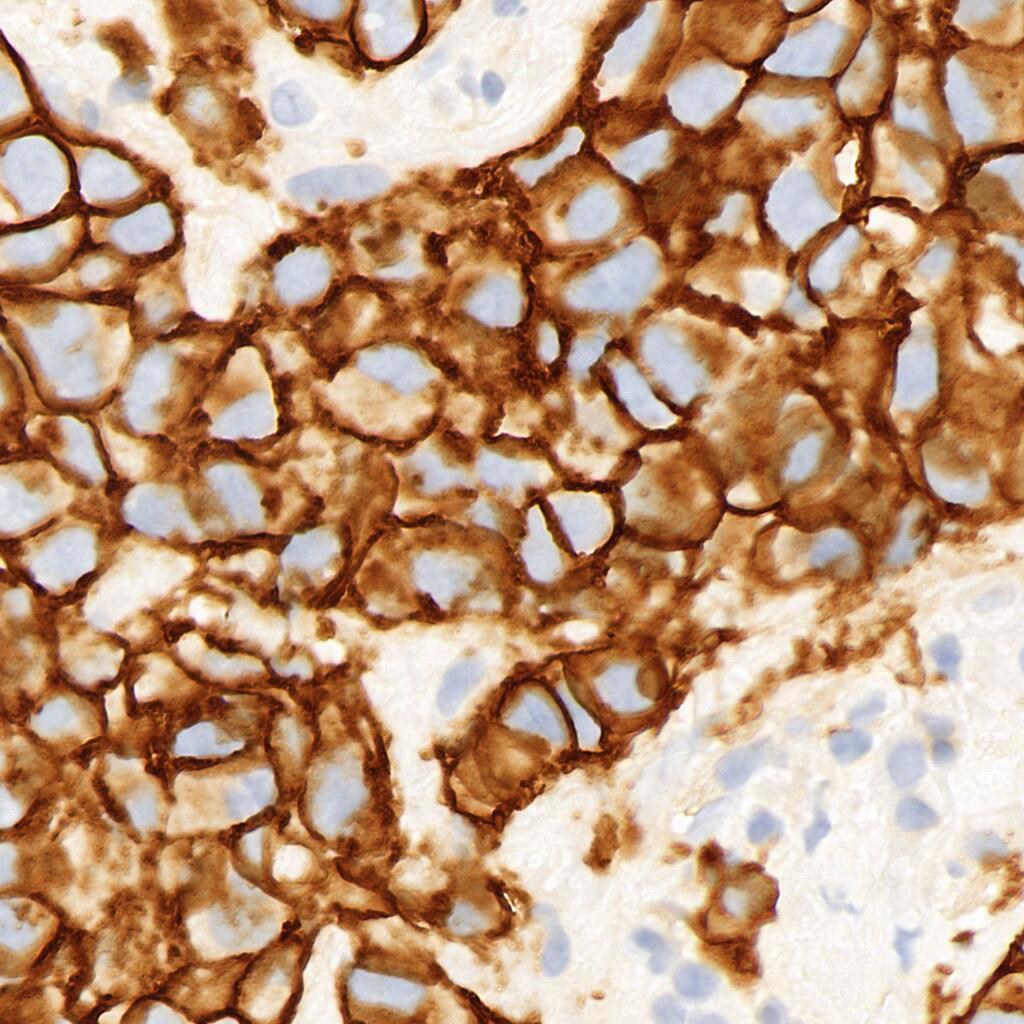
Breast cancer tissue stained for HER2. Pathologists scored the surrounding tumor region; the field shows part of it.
The region is positive for HER2 by immunohistochemistry (score 3+).